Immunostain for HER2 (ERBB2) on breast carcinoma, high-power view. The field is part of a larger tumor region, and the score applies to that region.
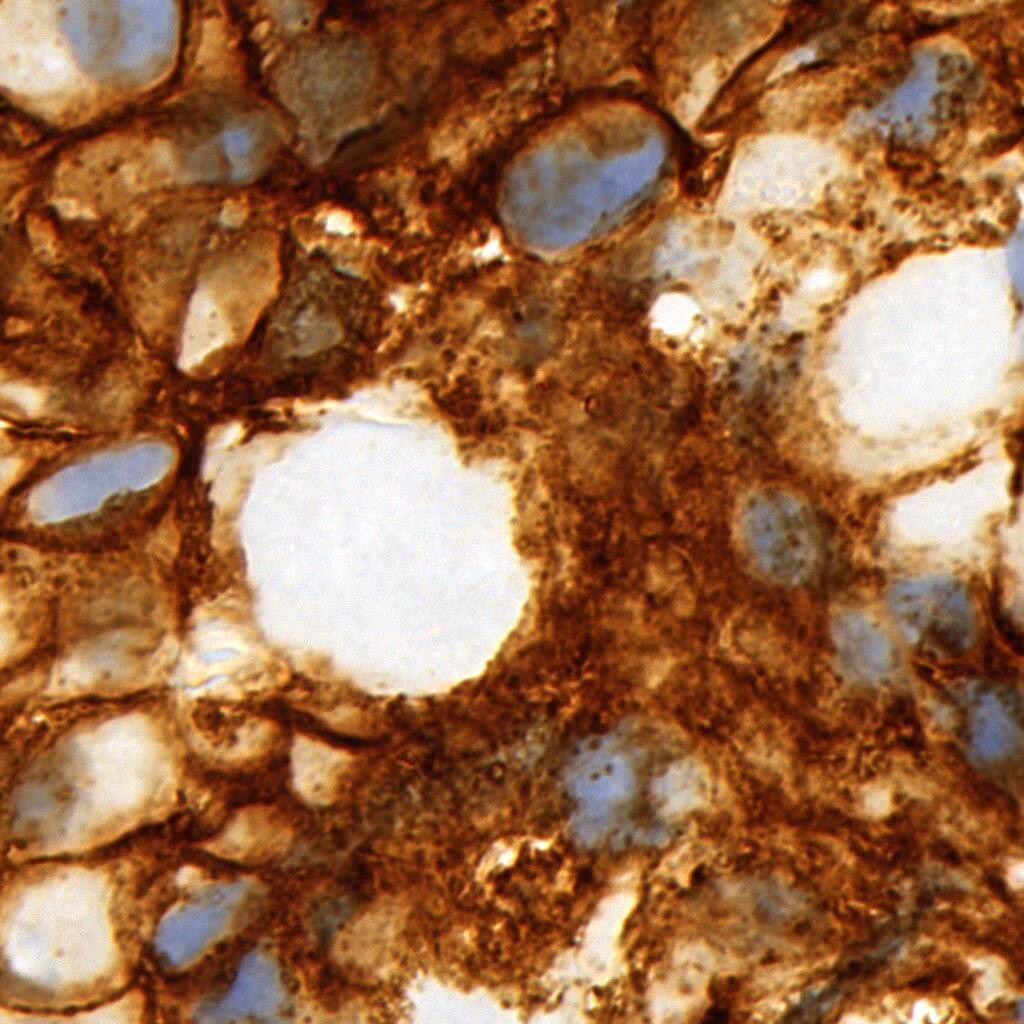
{"region_her2_ihc_score": "3+", "interpretation": "positive"}